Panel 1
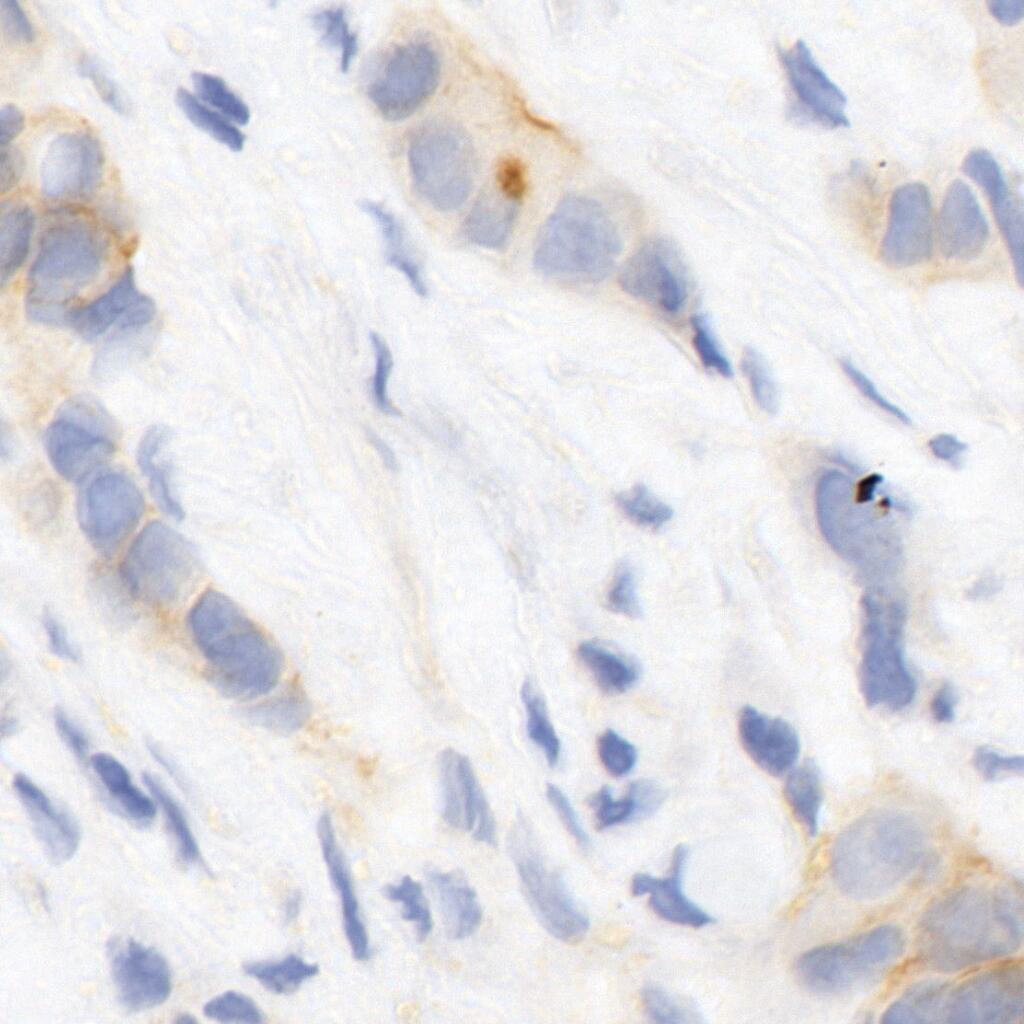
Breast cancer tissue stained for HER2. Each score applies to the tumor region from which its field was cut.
IHC score of the tumor region: 1+
Interpretation: negative
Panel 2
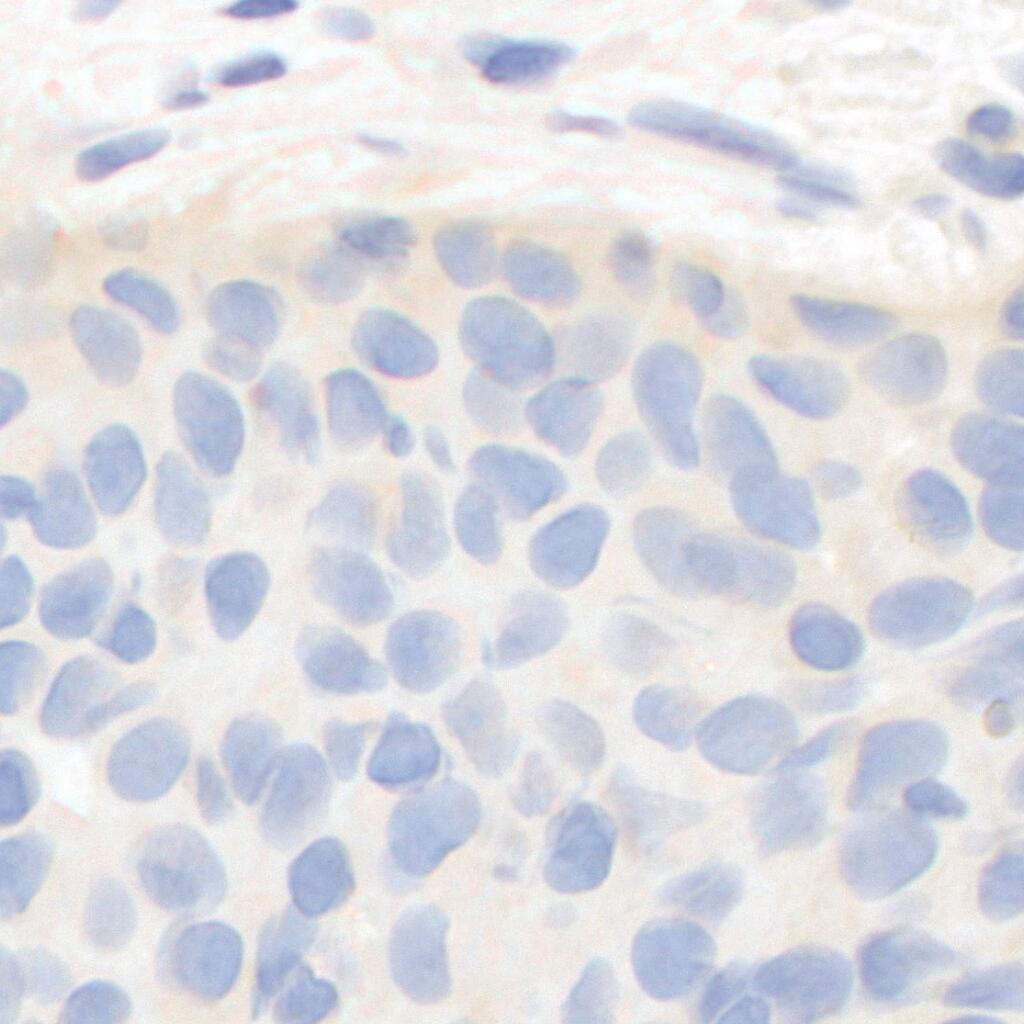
IHC score of the tumor region: 0
Interpretation: negative